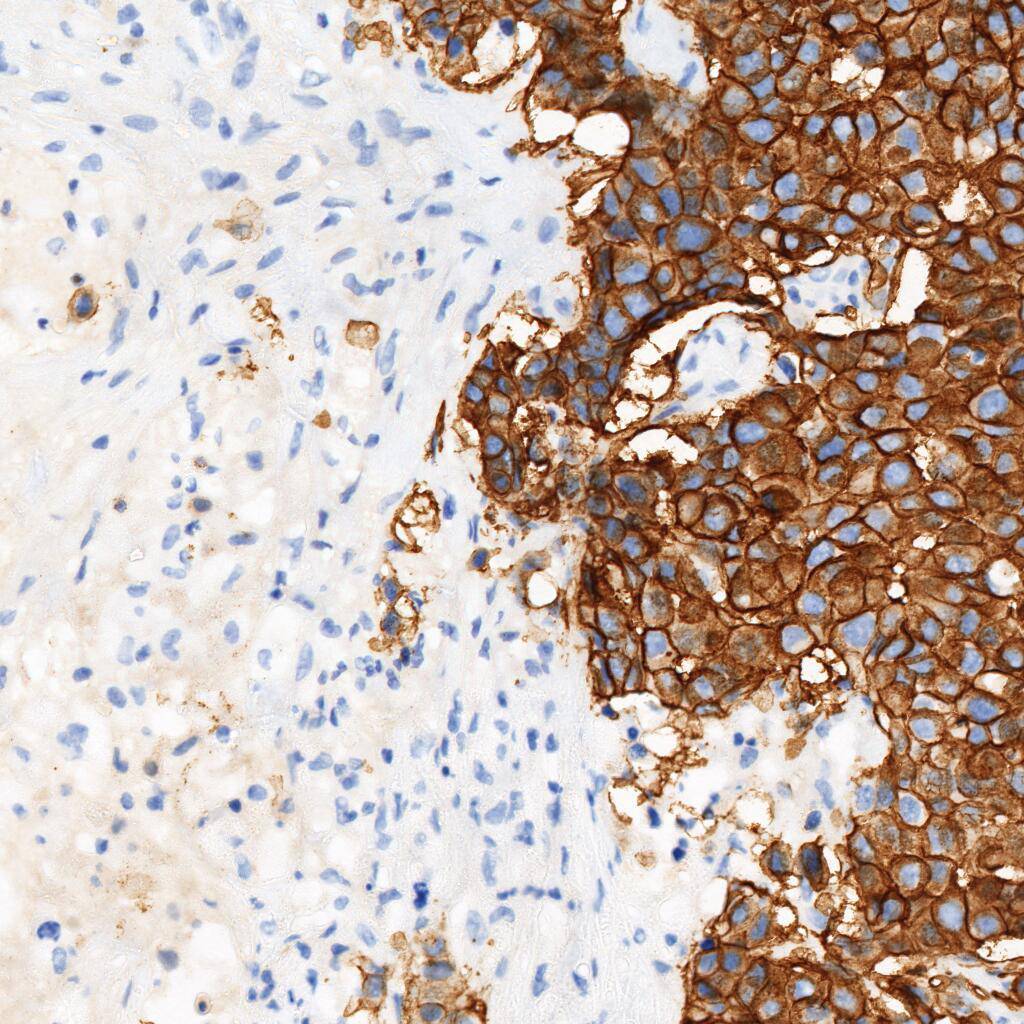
HER2 IHC of a breast tumor.
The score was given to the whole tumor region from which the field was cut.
IHC score of the tumor region: 3+
Interpretation: positive